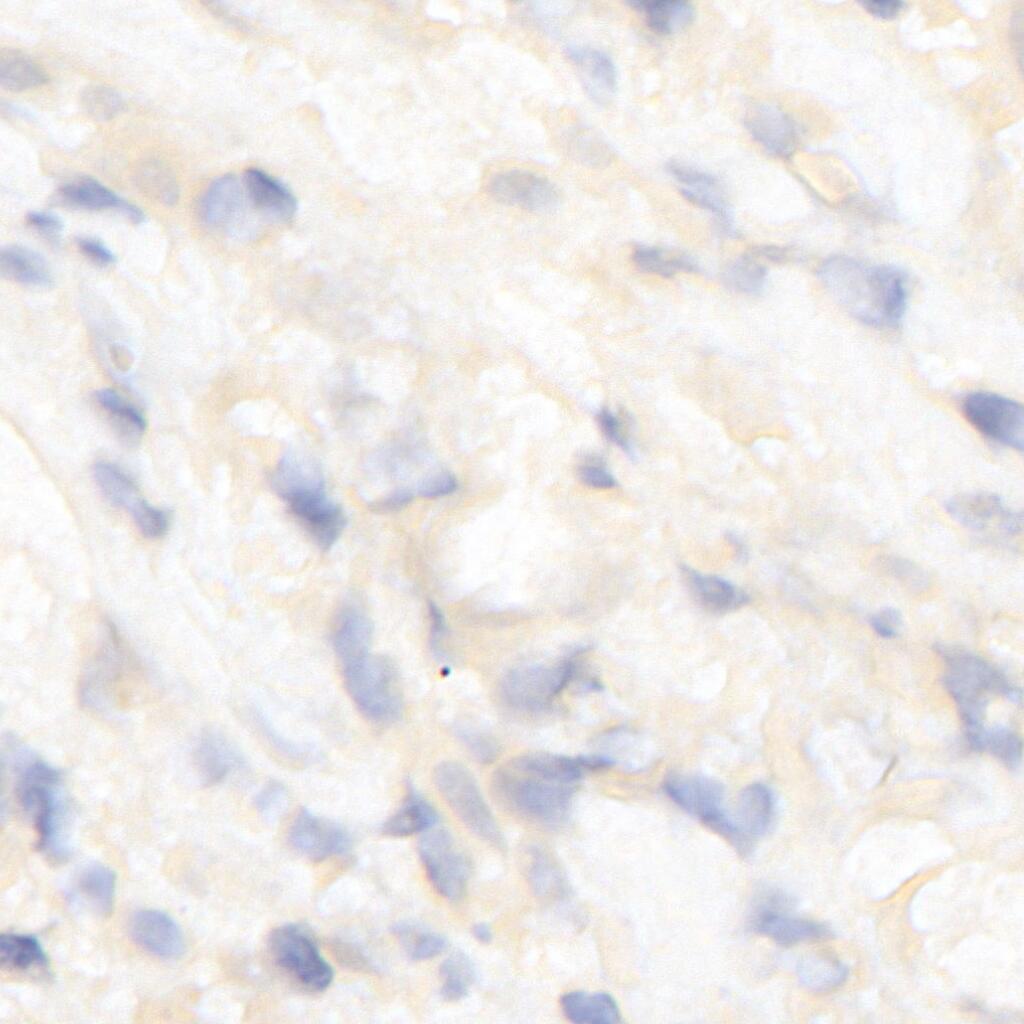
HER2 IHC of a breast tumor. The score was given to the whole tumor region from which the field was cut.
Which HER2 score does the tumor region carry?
The region is negative for HER2 by immunohistochemistry (score 0).